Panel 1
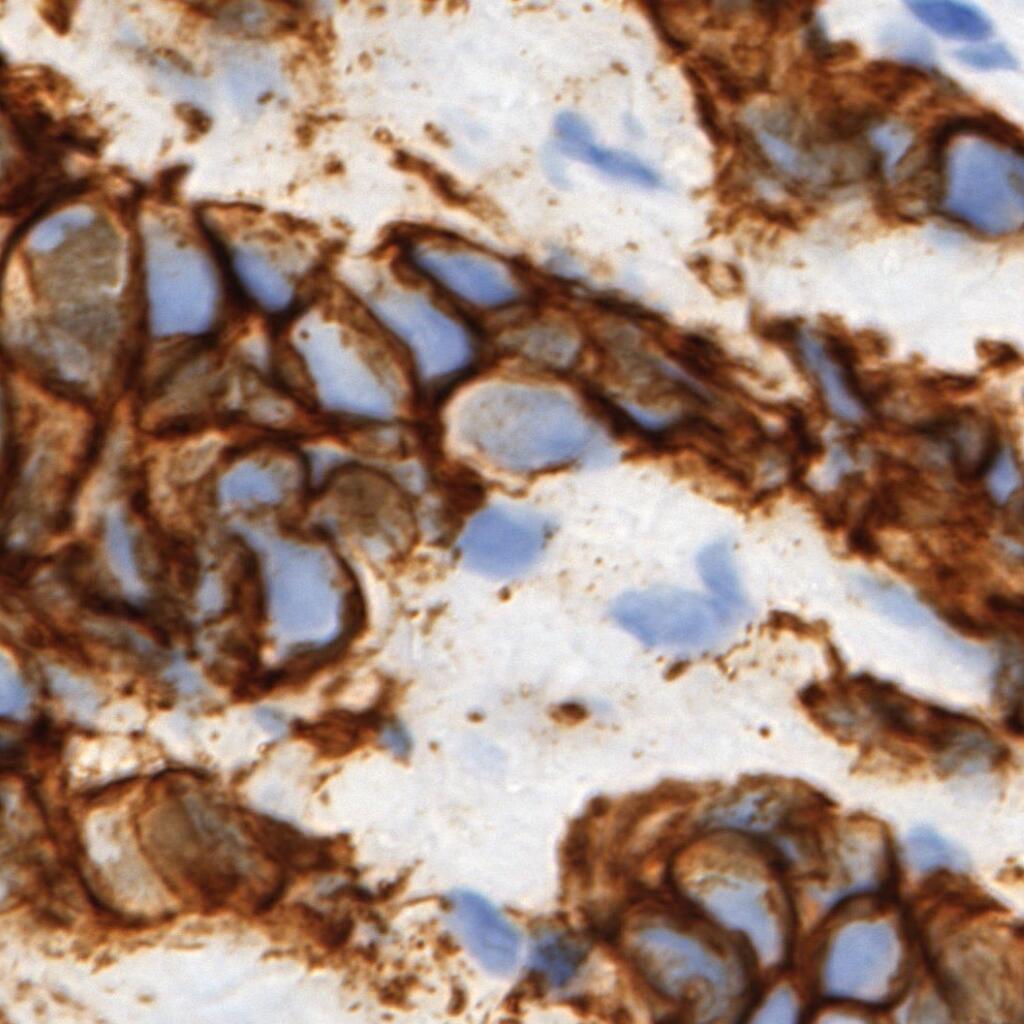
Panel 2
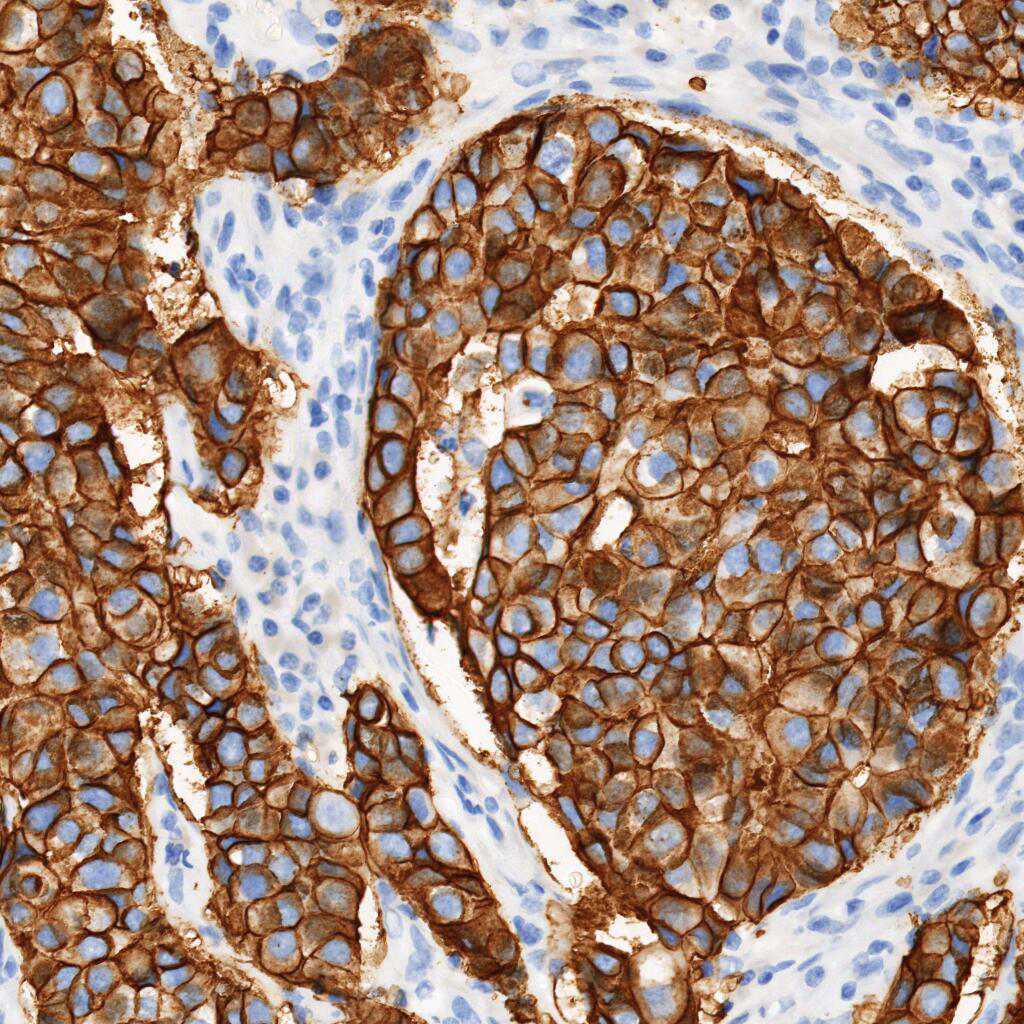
HER2 immunohistochemistry of breast cancer at high magnification.
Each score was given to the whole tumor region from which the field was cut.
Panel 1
Region's HER2 IHC score: 3+
Interpretation: positive
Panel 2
Region's HER2 IHC score: 3+
Interpretation: positive